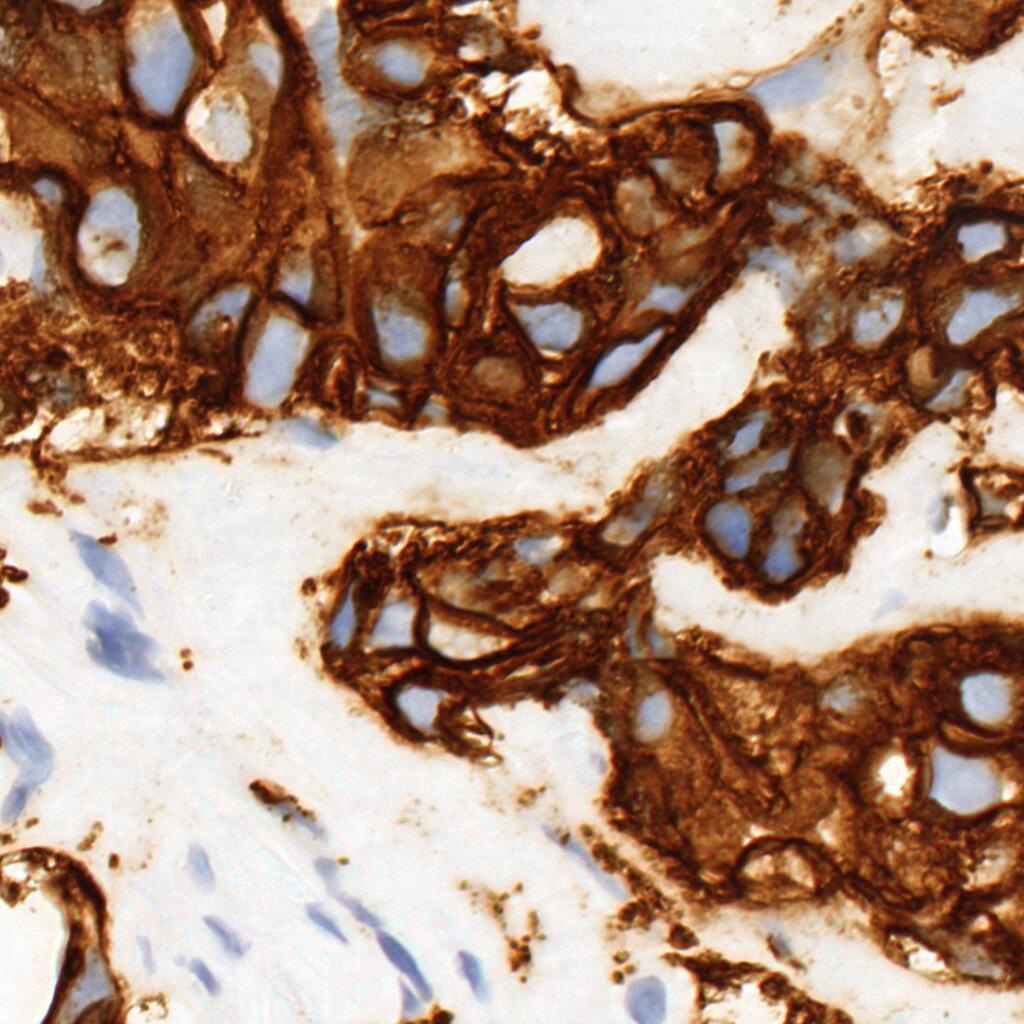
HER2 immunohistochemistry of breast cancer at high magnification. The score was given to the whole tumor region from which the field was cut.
HER2 score of the region: 3+ (positive).